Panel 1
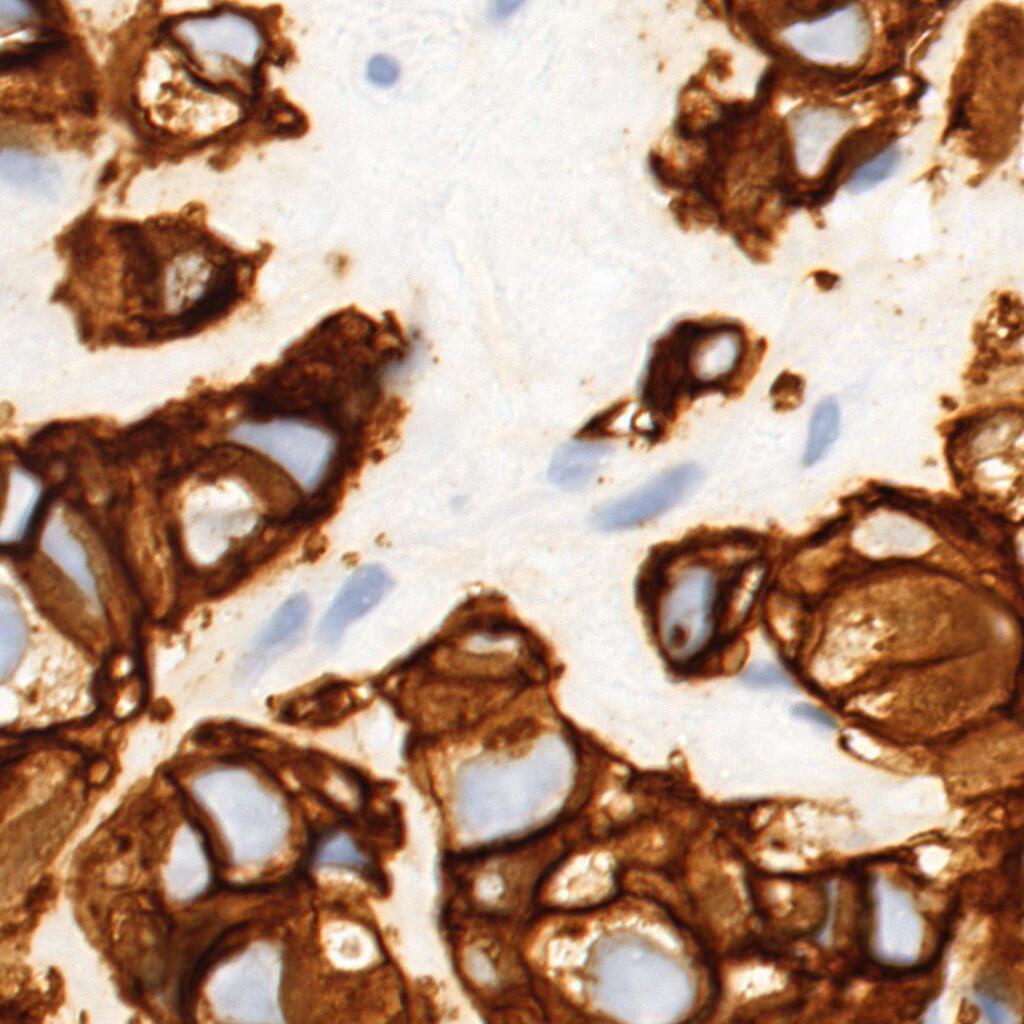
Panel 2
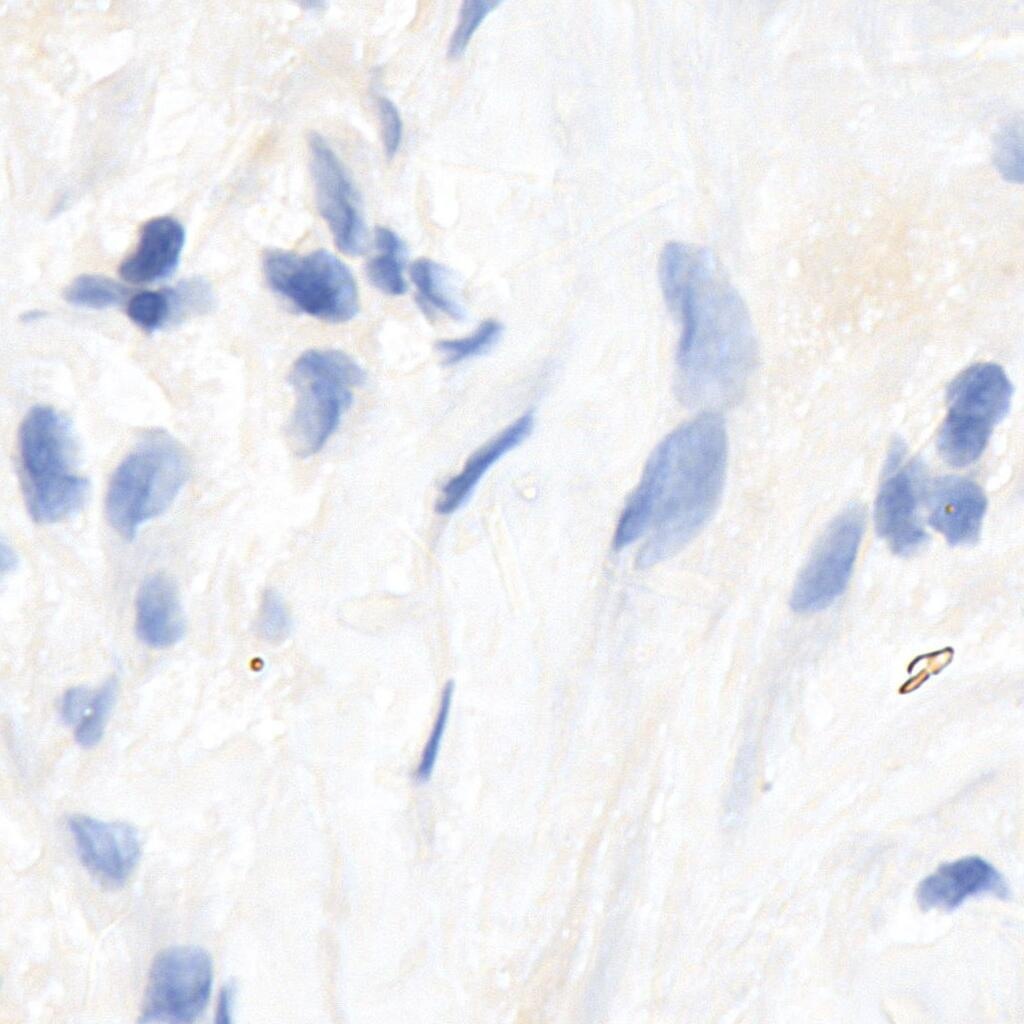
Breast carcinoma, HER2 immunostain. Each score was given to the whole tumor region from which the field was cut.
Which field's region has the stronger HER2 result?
The region of Panel 1 (3+) scores higher than the region of Panel 2 (0).
Panel 1: positive.
Panel 2: negative.